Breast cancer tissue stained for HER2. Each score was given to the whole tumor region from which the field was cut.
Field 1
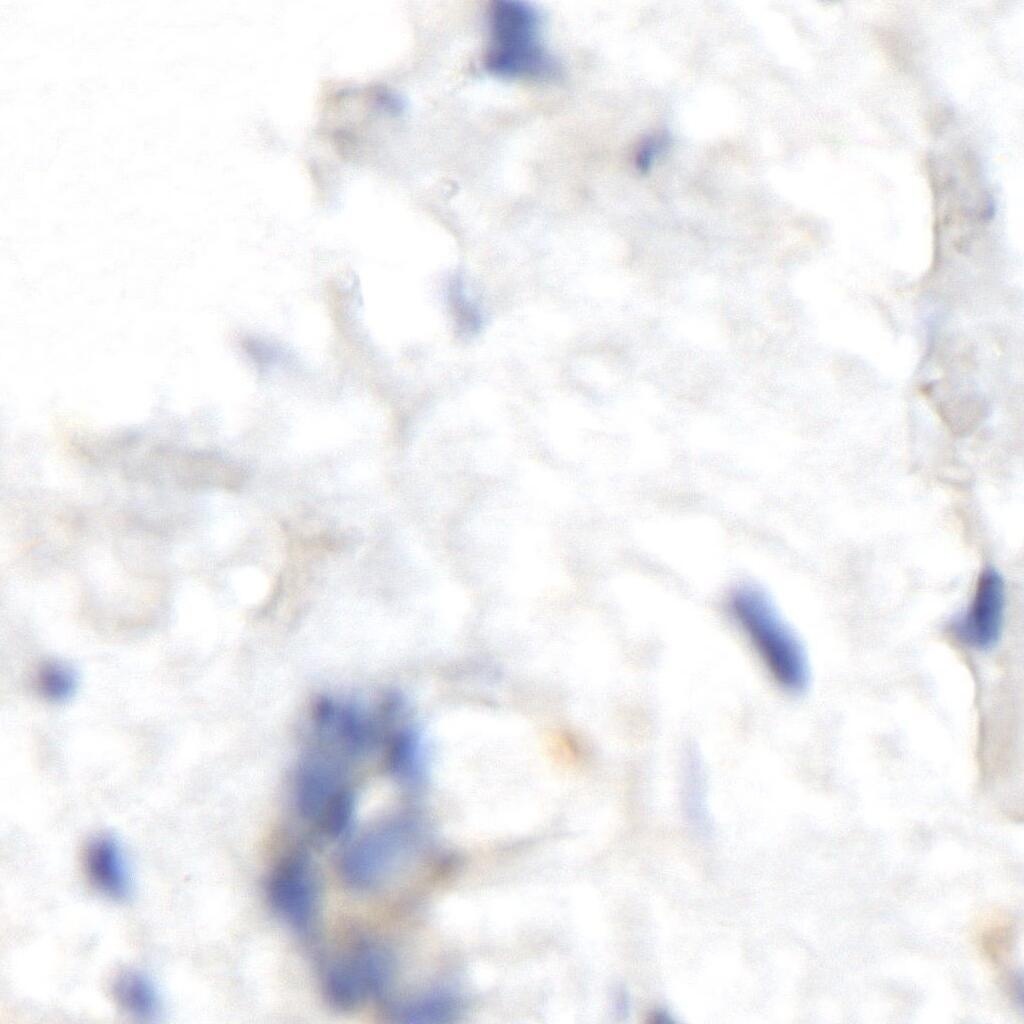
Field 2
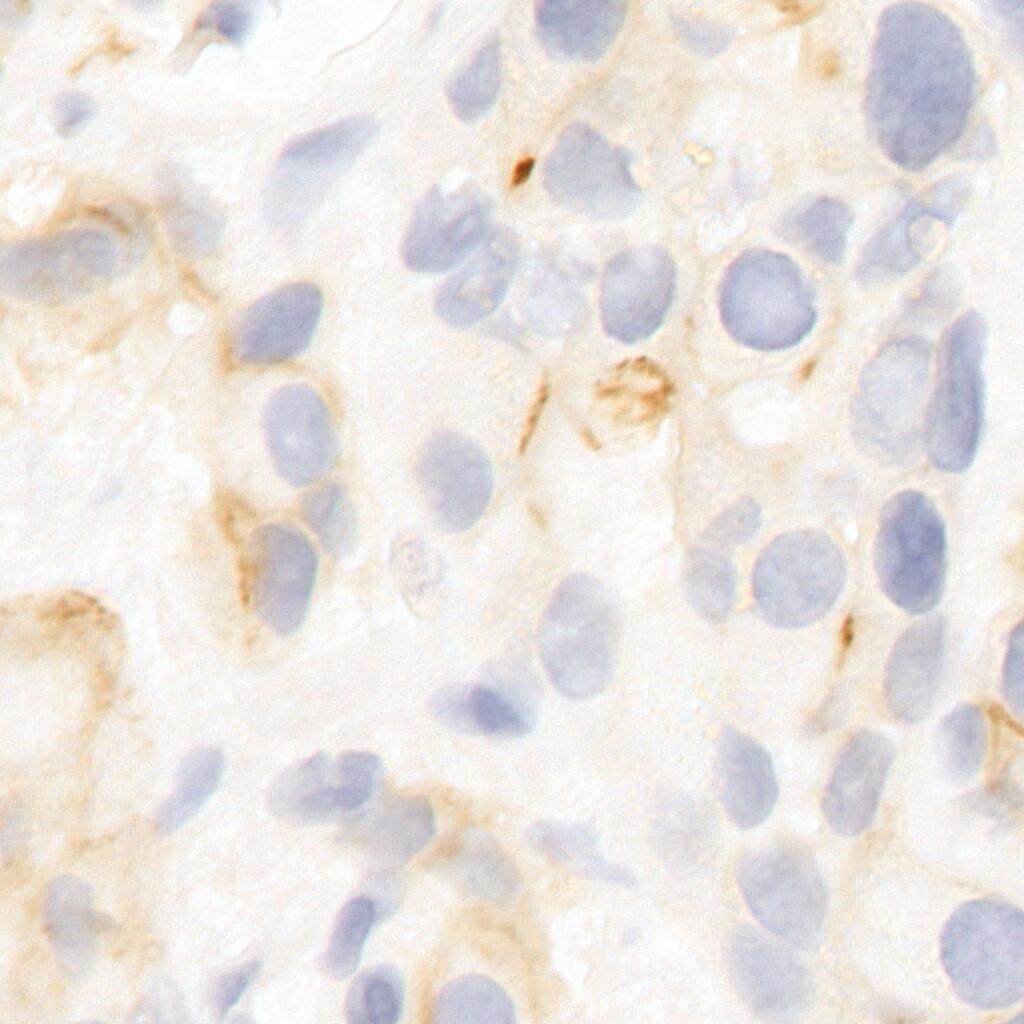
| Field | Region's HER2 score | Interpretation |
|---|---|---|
| 1 | 0 | negative |
| 2 | 1+ | negative |